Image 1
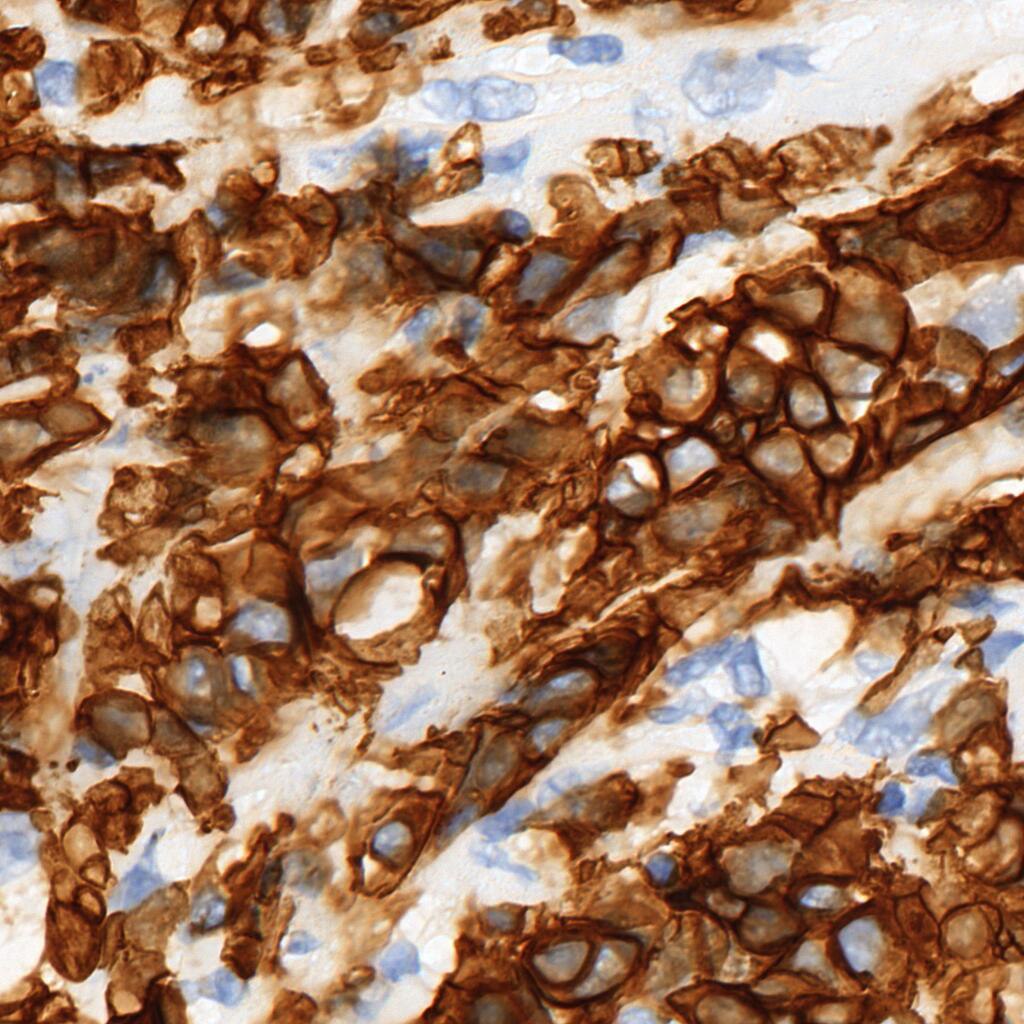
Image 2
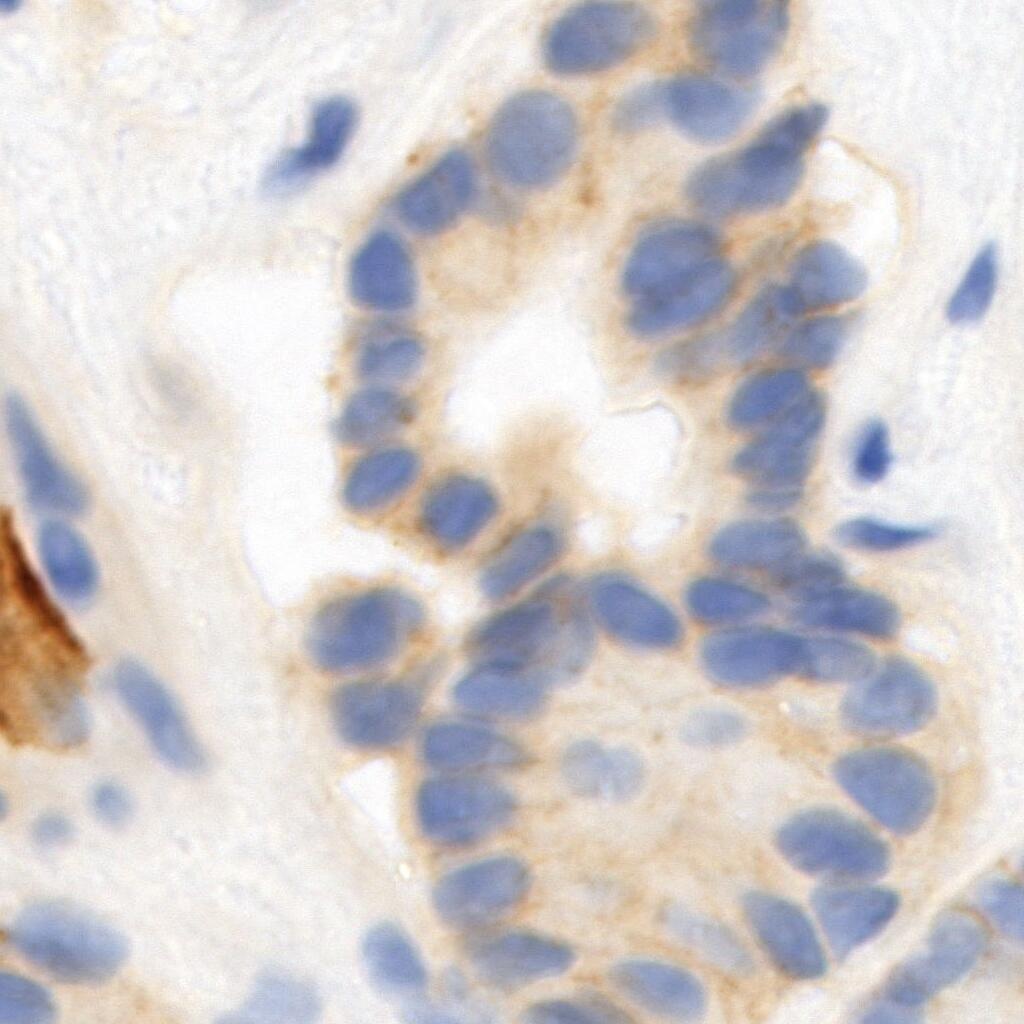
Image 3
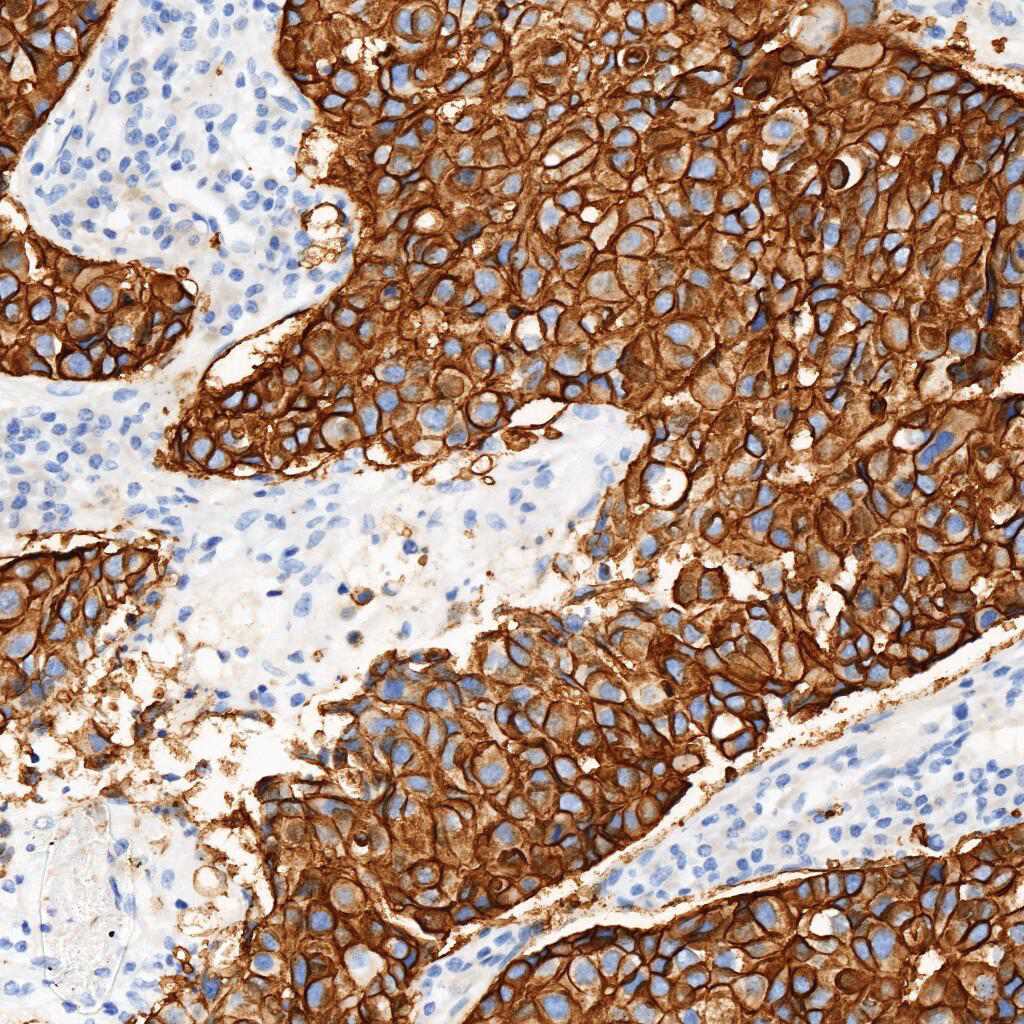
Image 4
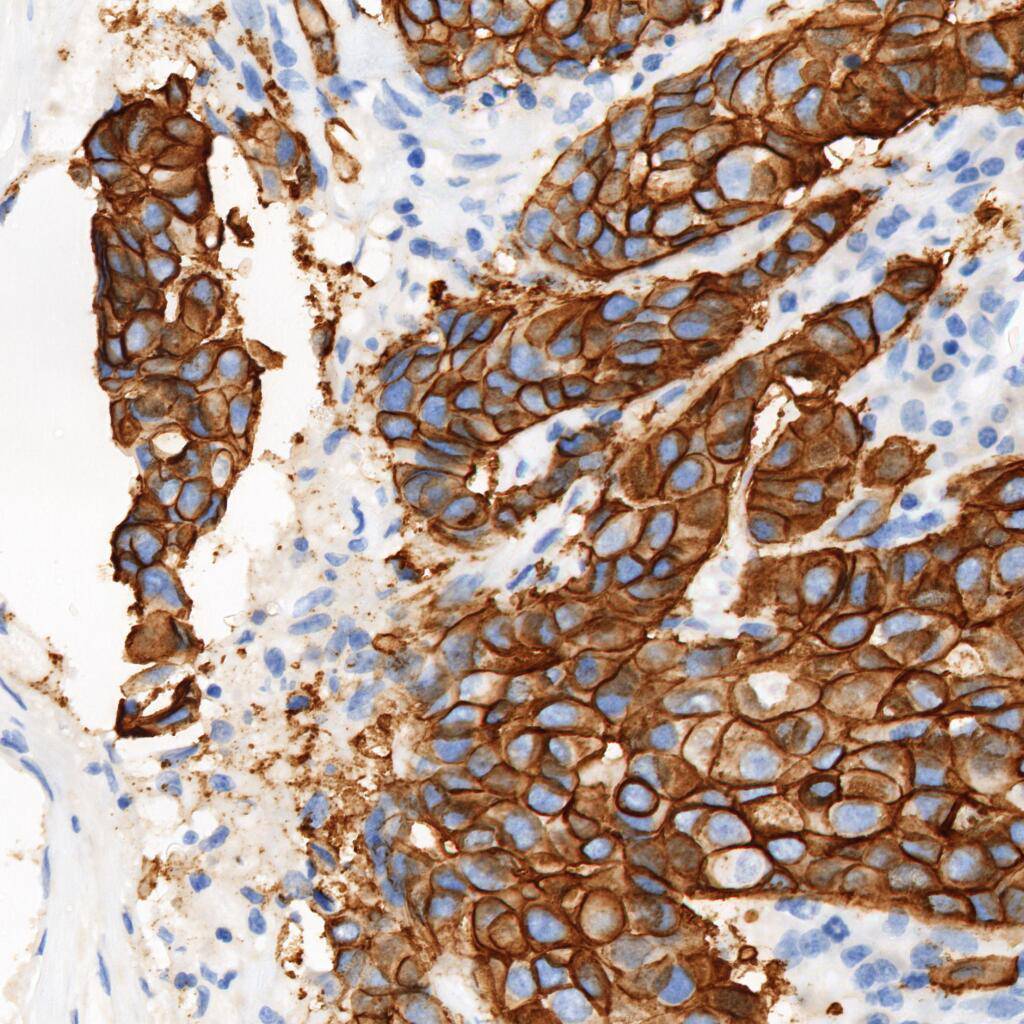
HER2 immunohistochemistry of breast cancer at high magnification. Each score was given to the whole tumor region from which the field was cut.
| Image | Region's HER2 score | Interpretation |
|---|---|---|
| 1 | 3+ | positive |
| 2 | 2+ | equivocal |
| 3 | 3+ | positive |
| 4 | 3+ | positive |